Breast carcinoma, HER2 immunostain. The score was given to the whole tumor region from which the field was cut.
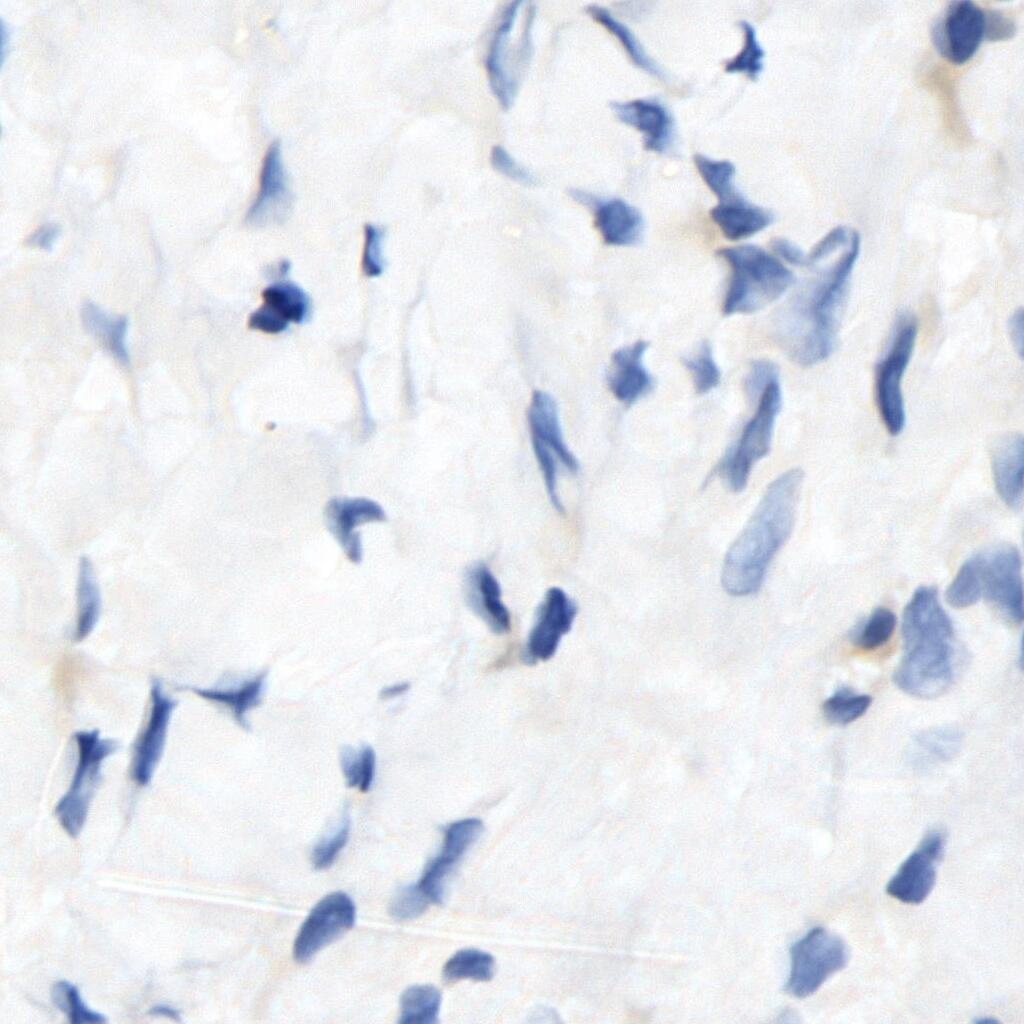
Region's HER2 IHC score: 0
Interpretation: negative